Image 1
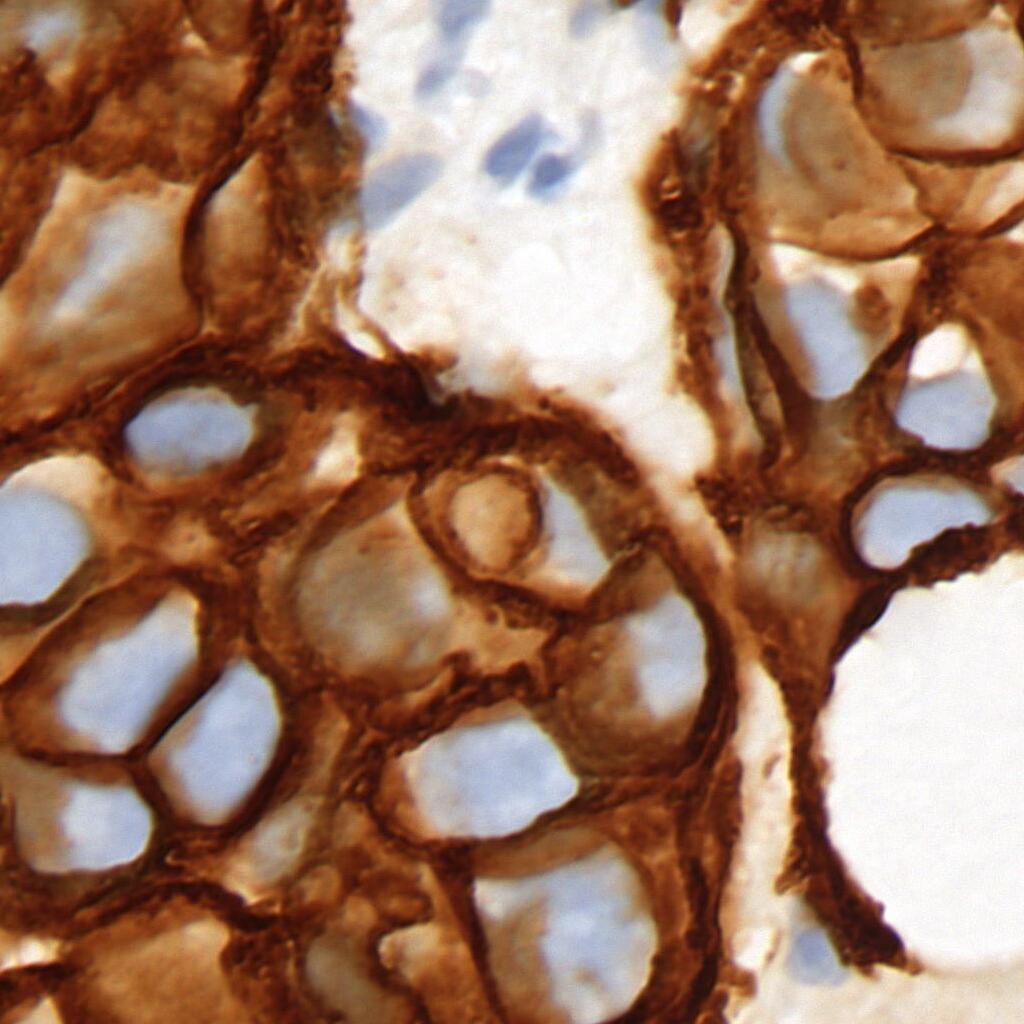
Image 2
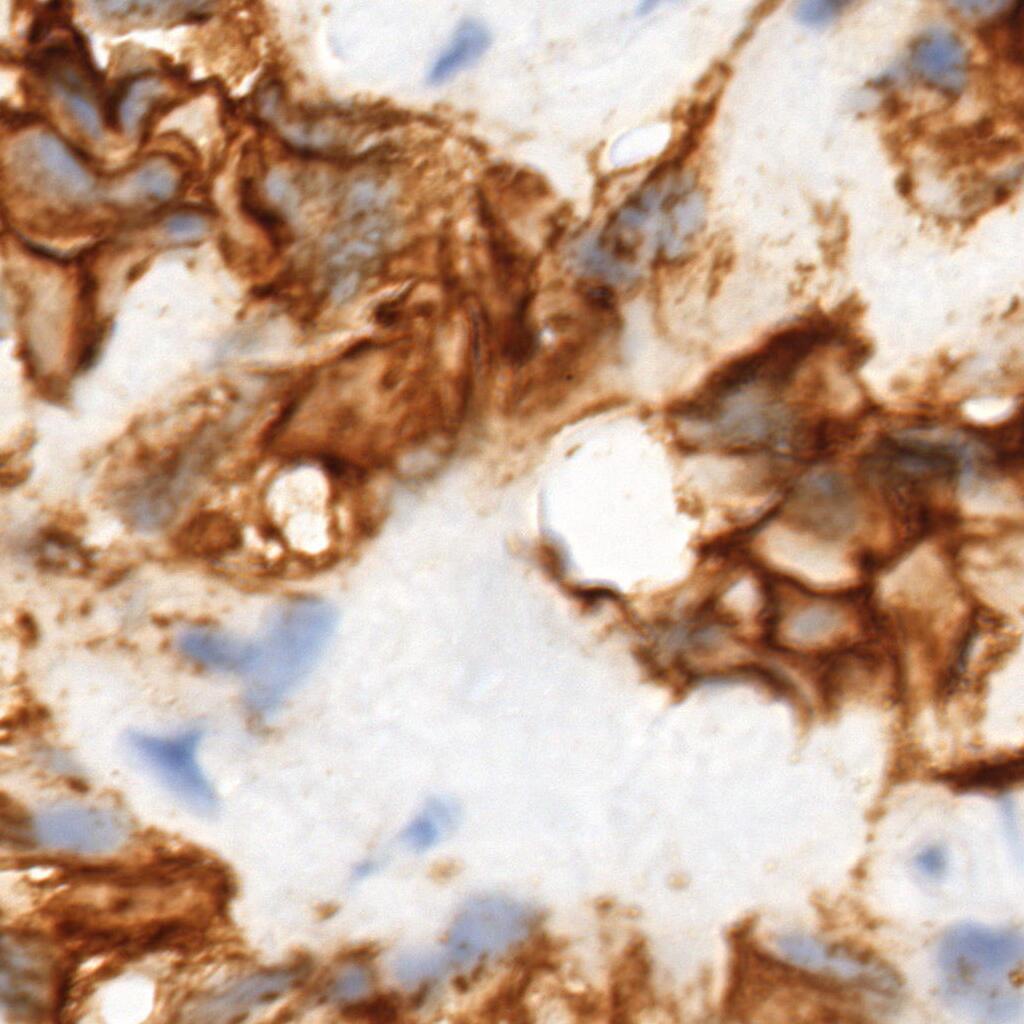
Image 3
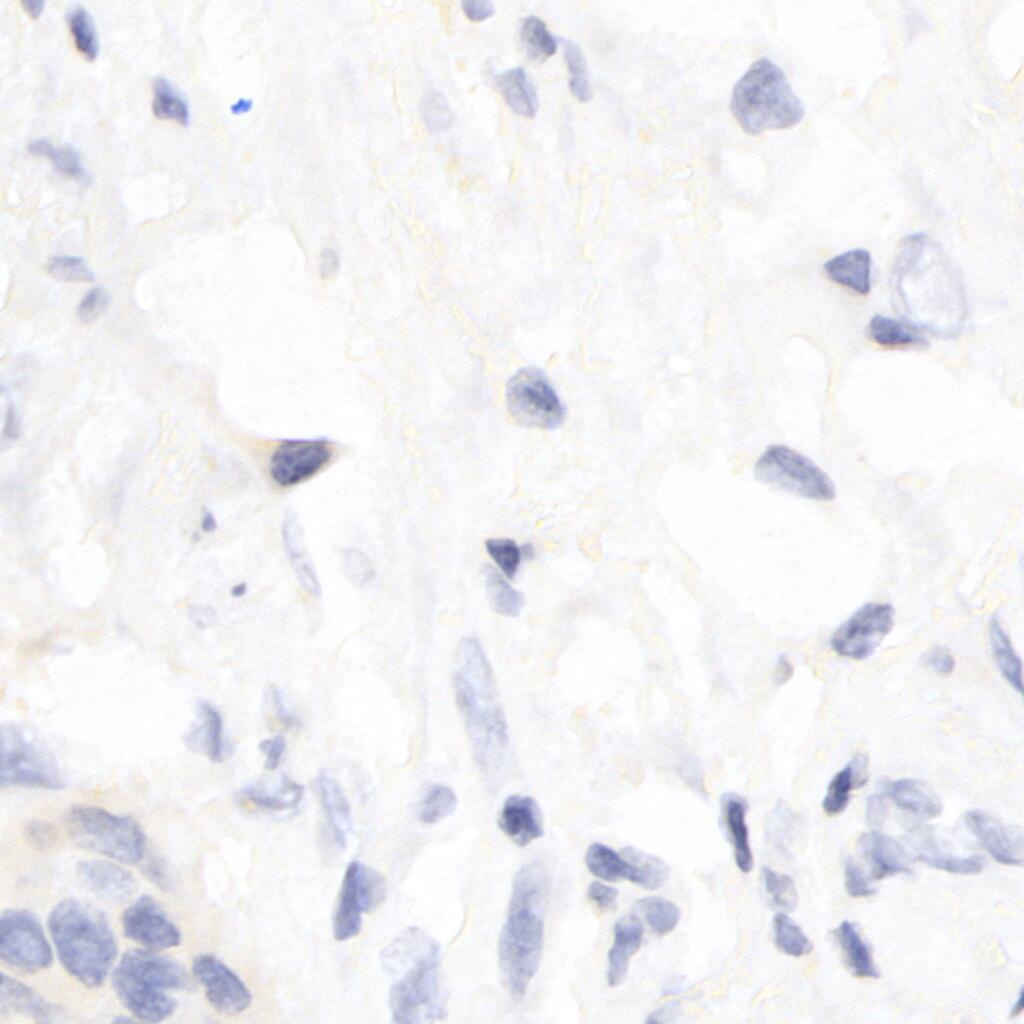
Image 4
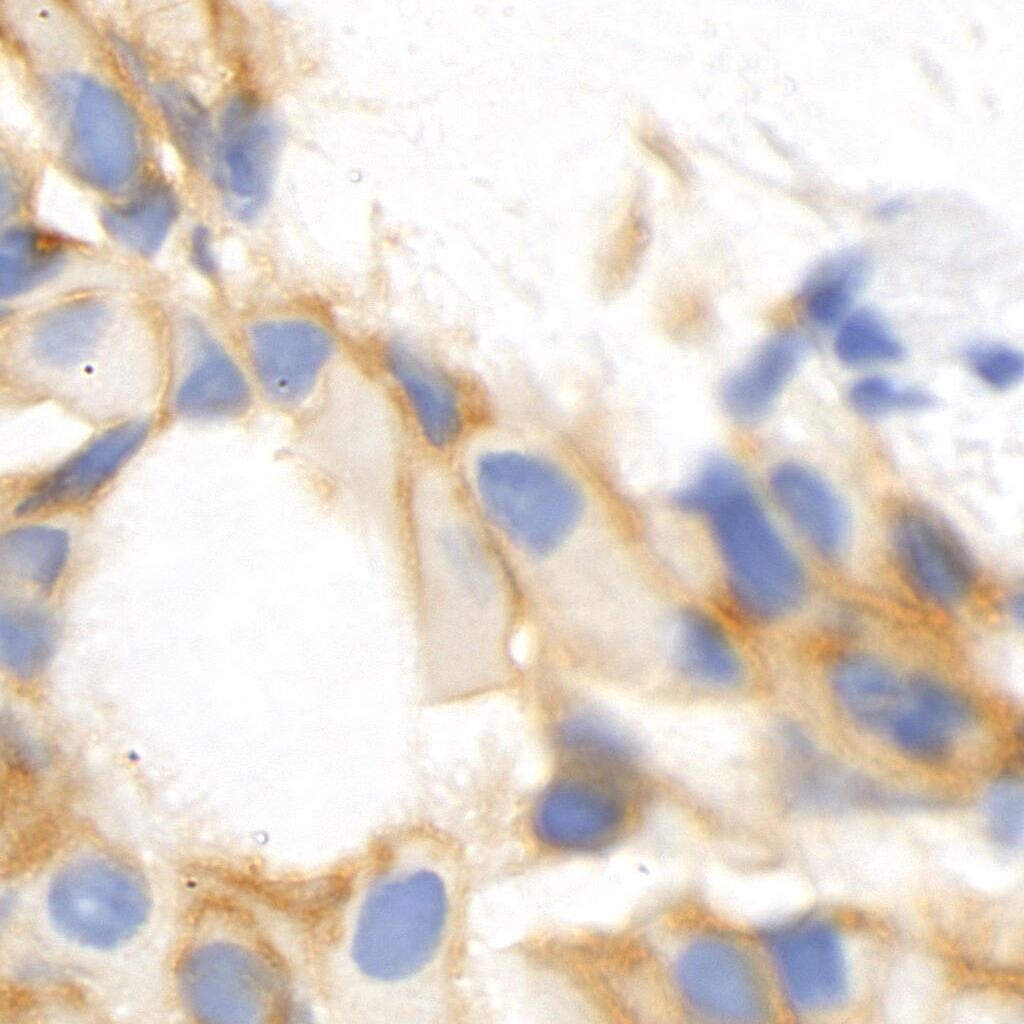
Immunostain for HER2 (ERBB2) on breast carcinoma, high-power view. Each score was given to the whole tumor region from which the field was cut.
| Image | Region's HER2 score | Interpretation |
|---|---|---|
| 1 | 3+ | positive |
| 2 | 3+ | positive |
| 3 | 0 | negative |
| 4 | 2+ | equivocal |